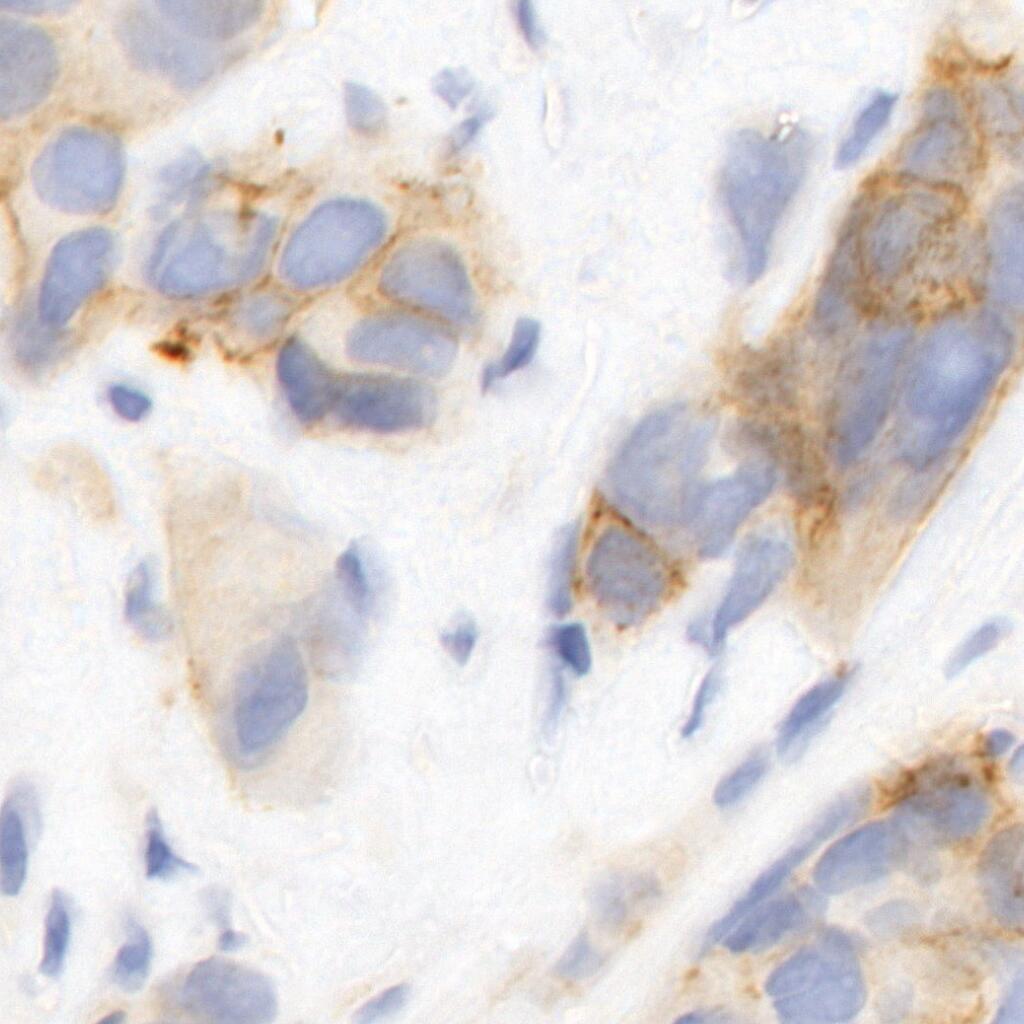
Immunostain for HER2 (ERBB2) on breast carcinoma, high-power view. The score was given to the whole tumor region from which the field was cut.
Region's HER2 IHC score: 1+
Interpretation: negative